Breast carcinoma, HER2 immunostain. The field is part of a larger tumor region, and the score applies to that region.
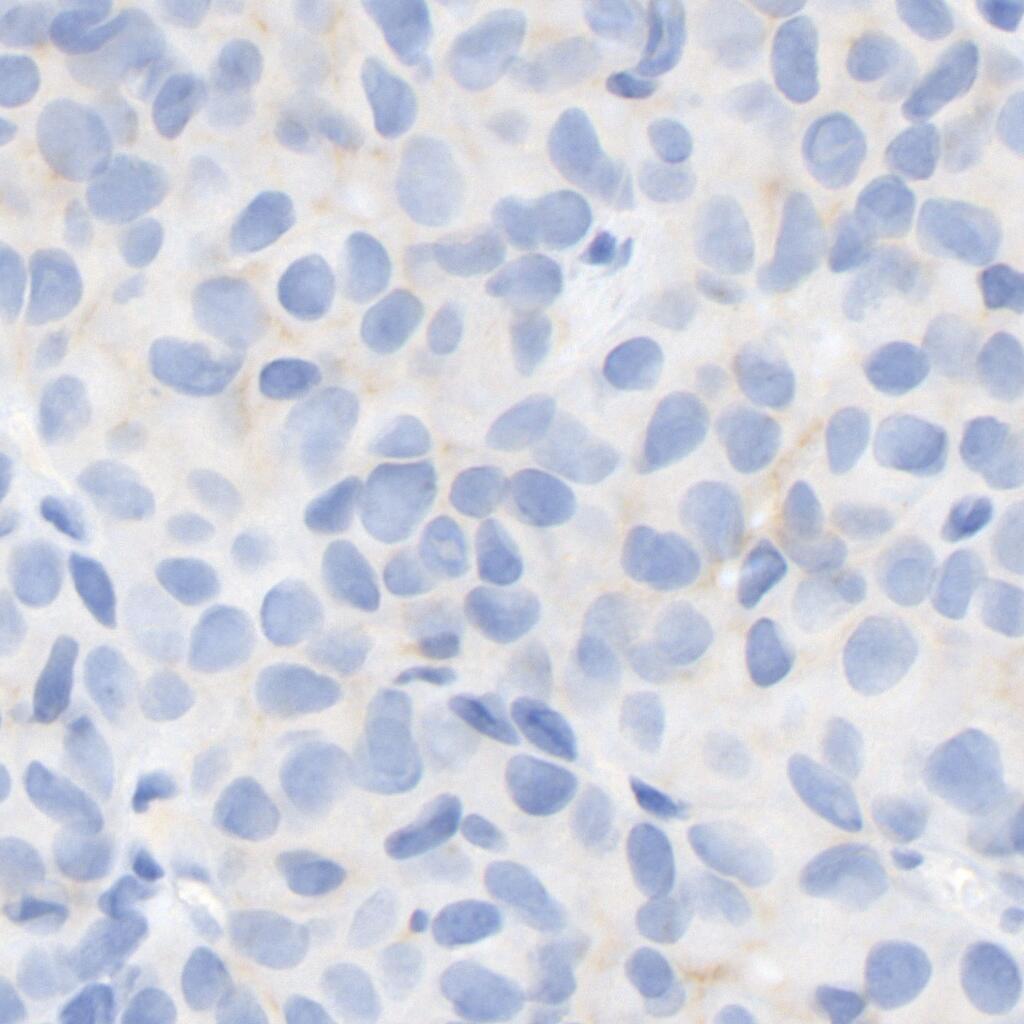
HER2 score of the region: 0
Interpretation: negative